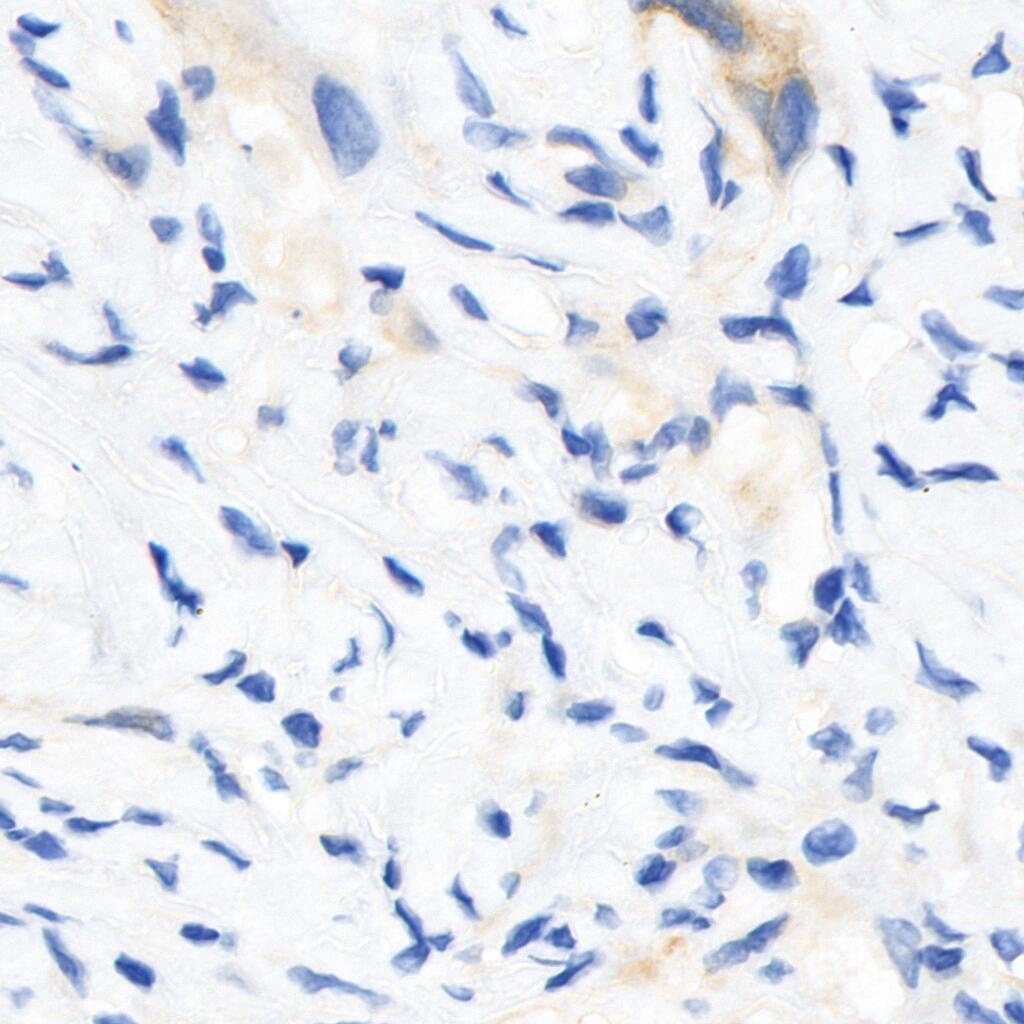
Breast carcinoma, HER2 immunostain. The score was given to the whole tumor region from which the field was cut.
Region's HER2 IHC score: 0
Interpretation: negative